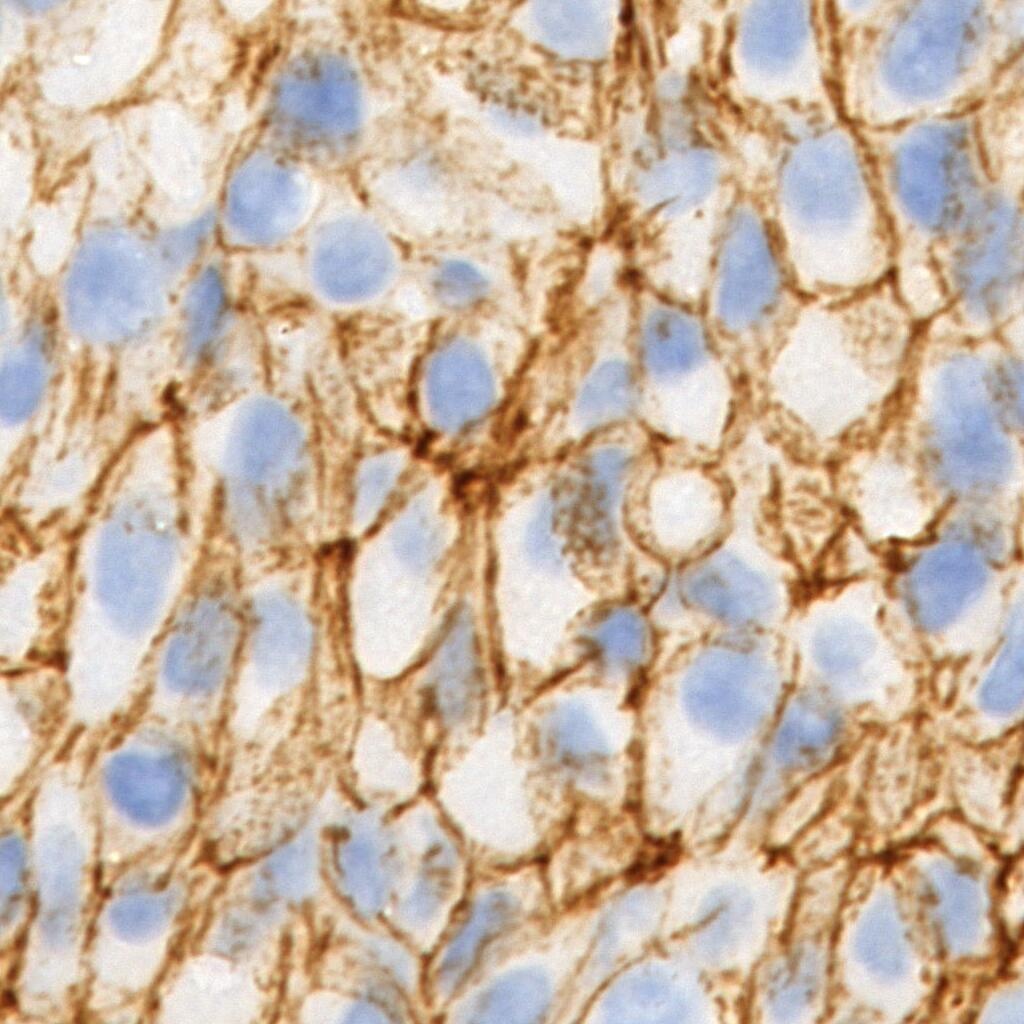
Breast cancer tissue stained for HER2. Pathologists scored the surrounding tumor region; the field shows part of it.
The region is equivocal for HER2 by immunohistochemistry (score 2+).